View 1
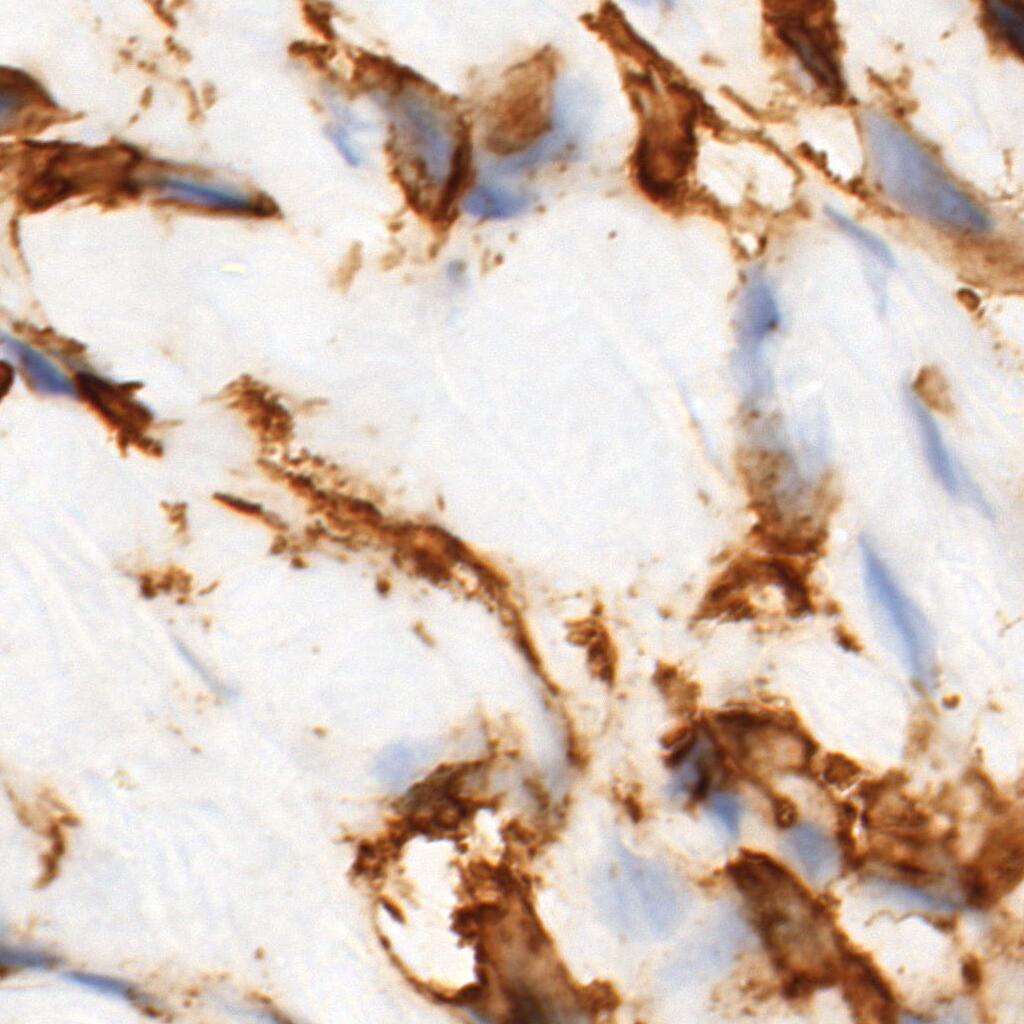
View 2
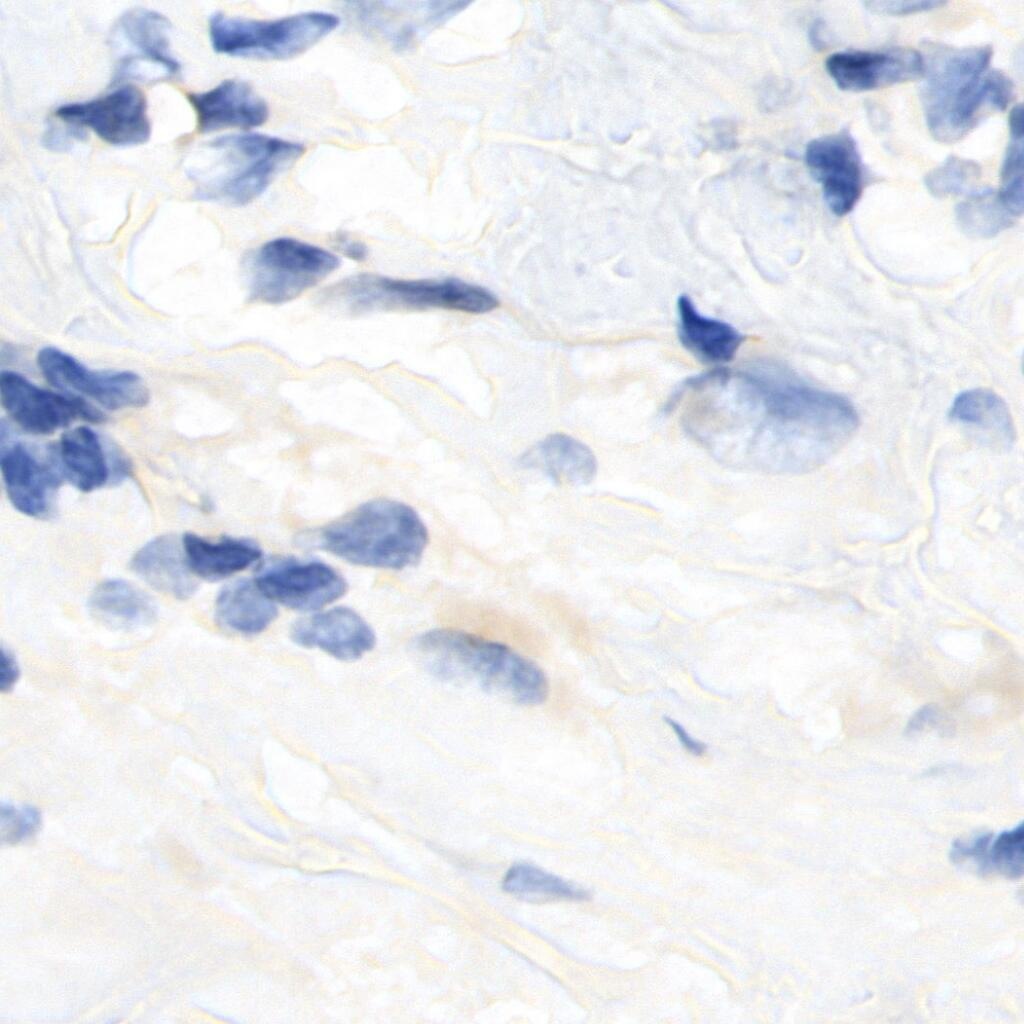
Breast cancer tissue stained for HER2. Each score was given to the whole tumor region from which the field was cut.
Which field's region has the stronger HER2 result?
The region of View 1 (3+) scores higher than the region of View 2 (0).
View 1: positive.
View 2: negative.